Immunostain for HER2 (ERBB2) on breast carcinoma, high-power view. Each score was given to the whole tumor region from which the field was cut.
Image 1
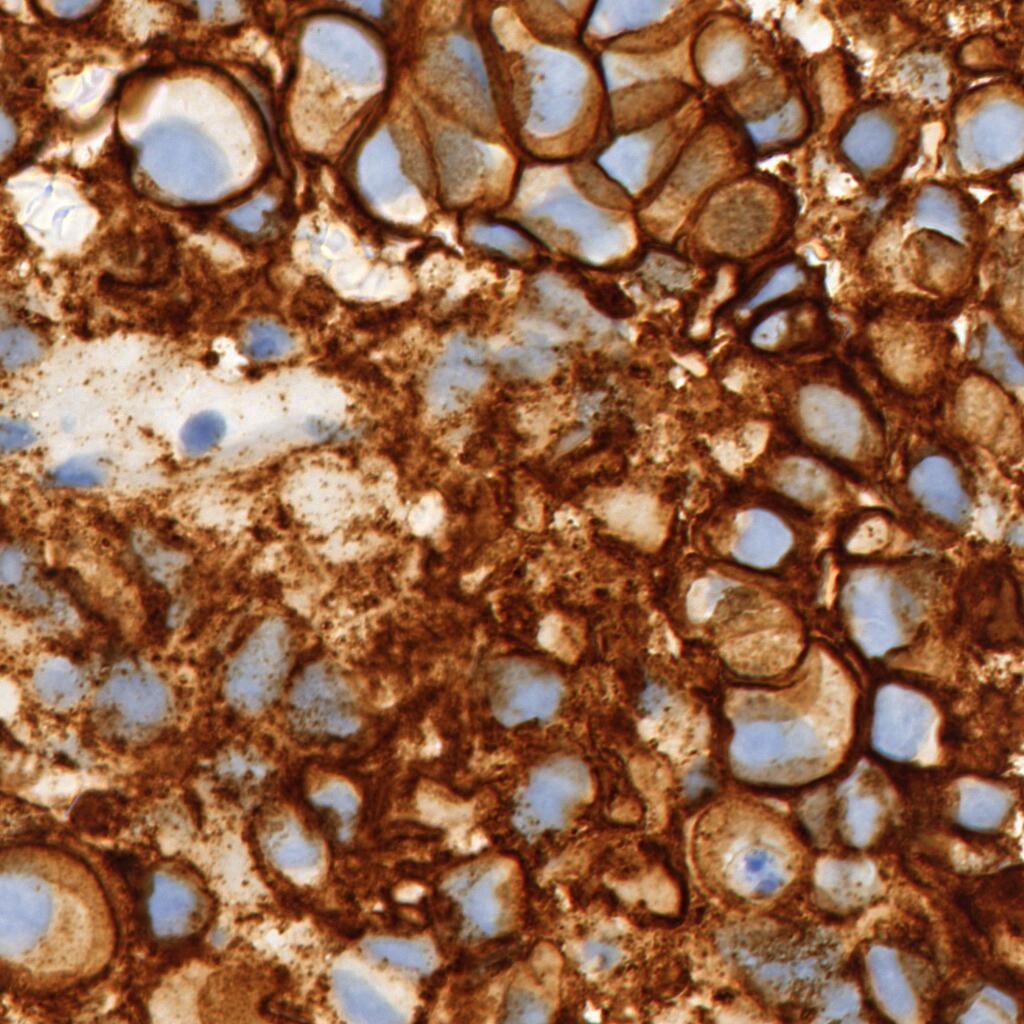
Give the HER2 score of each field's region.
The region scores 3+, a score defined as strong, complete circumferential membrane staining in more than 10% of tumor cells. The result is positive.
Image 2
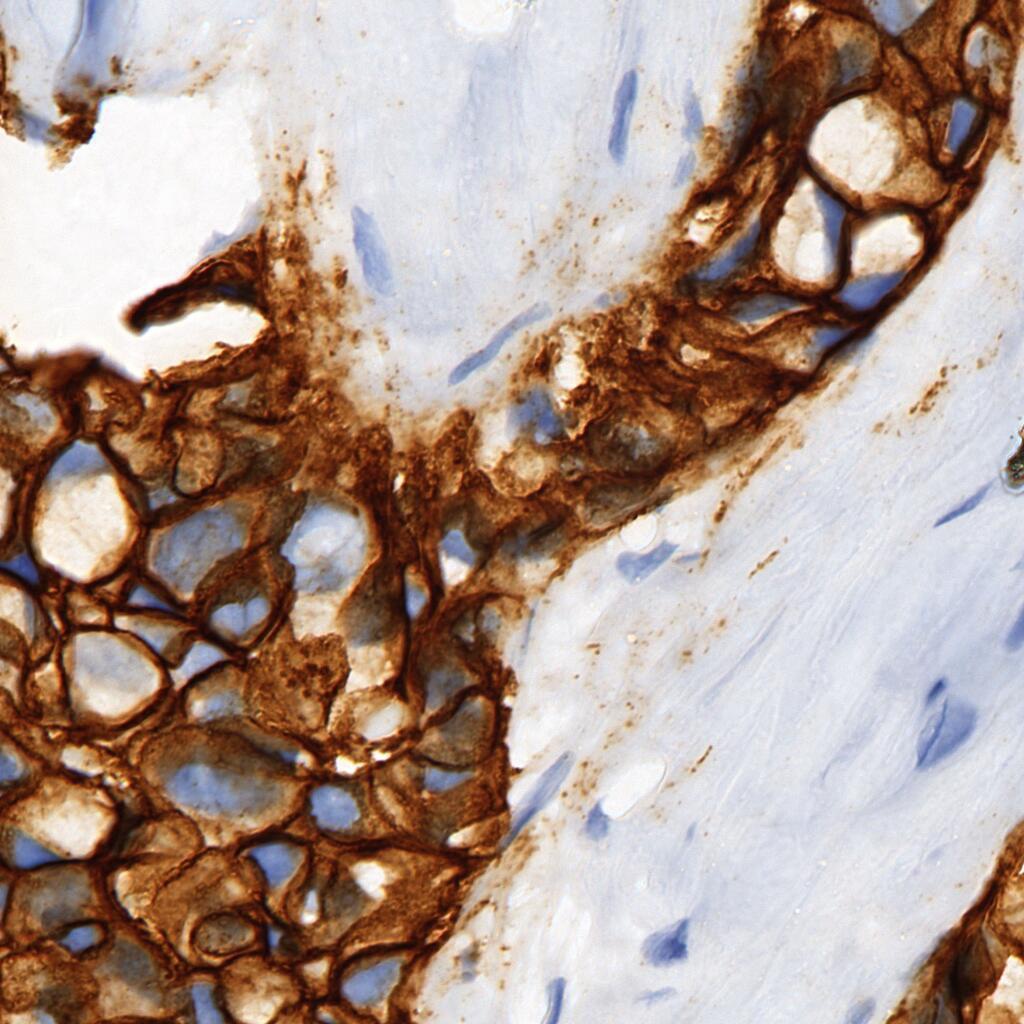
The region scores 3+, a score defined as intense, complete circumferential membrane staining in over 10% of tumor cells. The result is positive.